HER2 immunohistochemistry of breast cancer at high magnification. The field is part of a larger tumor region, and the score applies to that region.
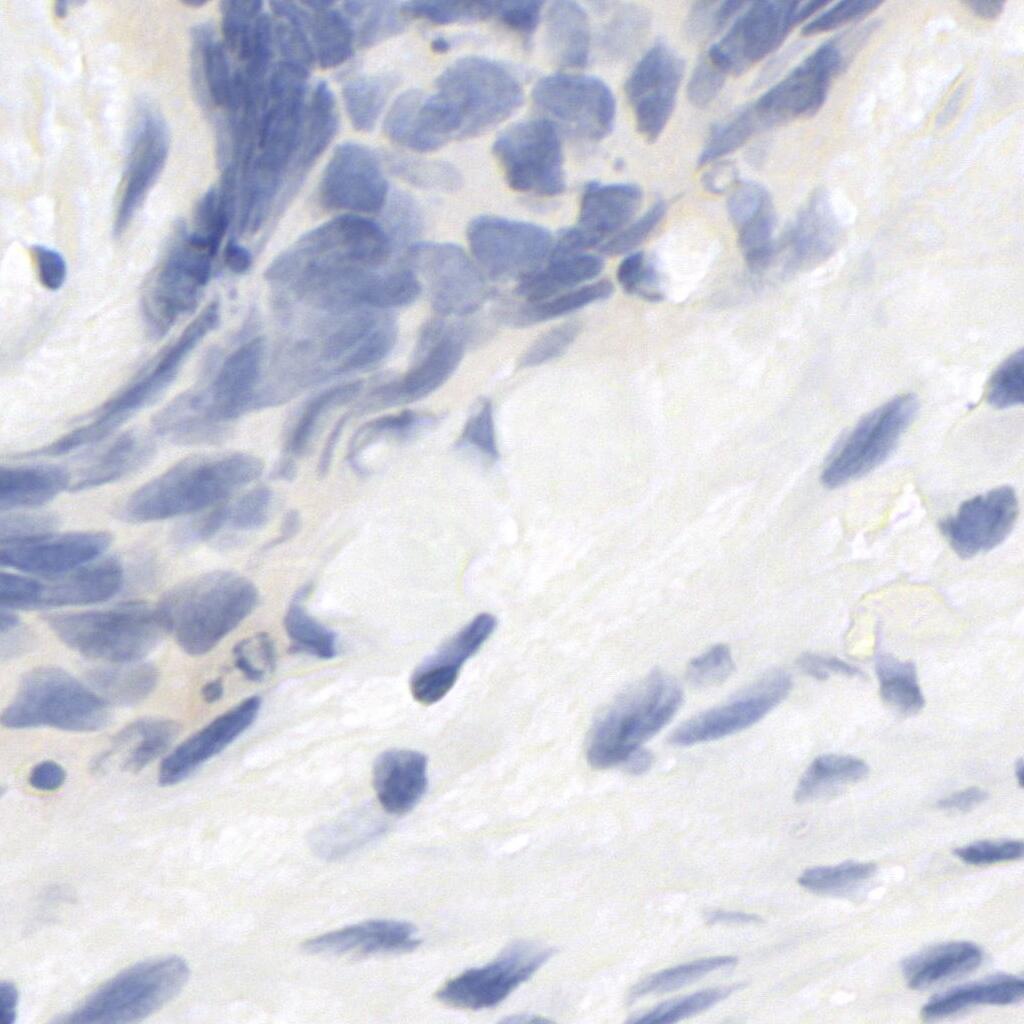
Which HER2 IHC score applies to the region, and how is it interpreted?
IHC score of the tumor region: 0 (negative).